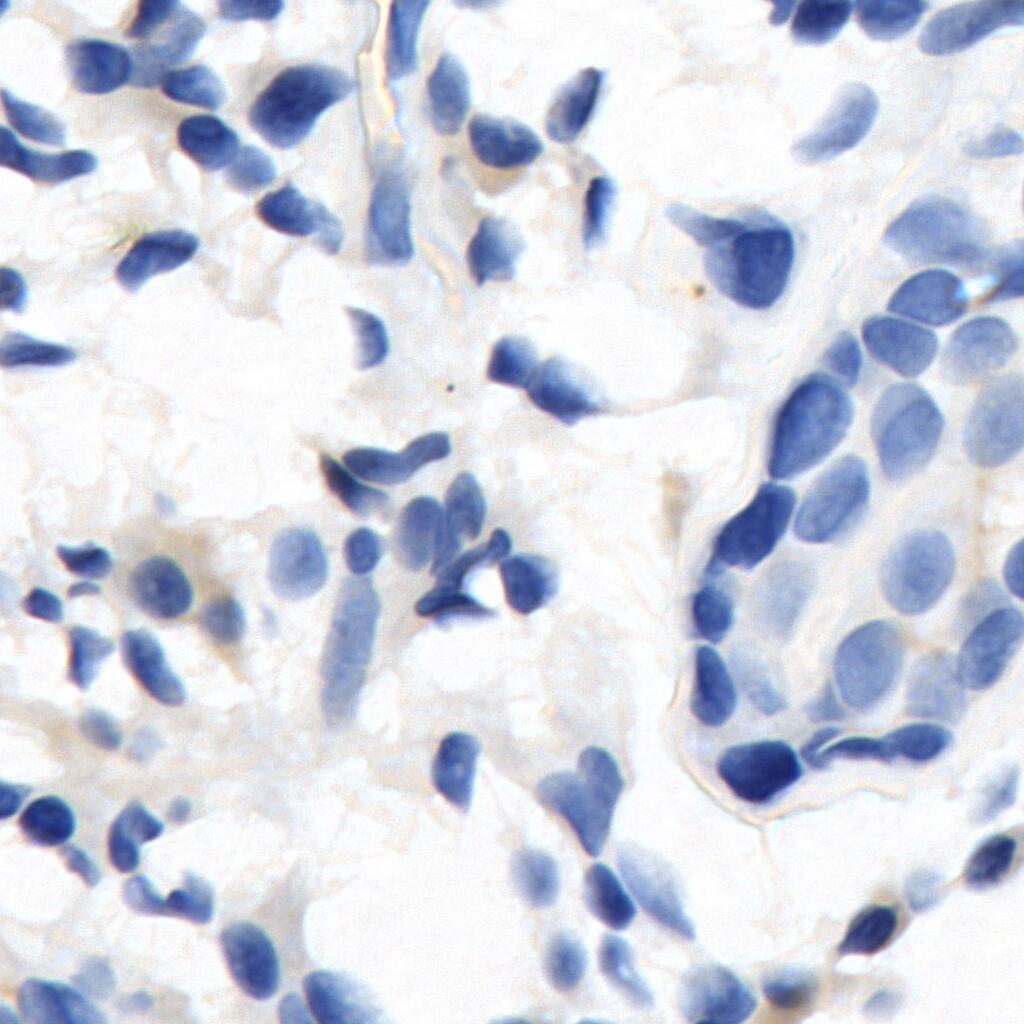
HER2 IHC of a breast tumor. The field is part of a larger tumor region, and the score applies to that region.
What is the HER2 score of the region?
The region is negative for HER2 by immunohistochemistry (score 0).